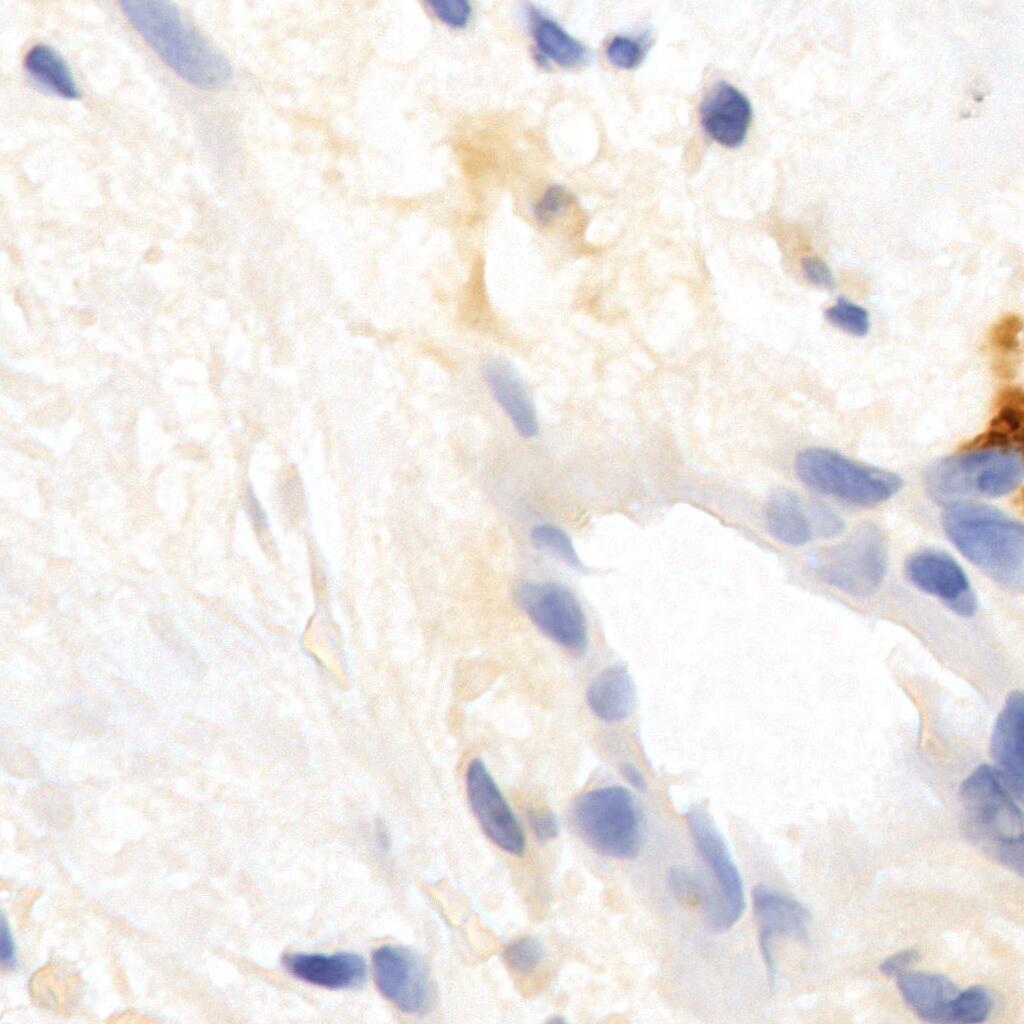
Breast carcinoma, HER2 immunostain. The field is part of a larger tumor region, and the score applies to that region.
IHC score of the tumor region: 0
Interpretation: negative